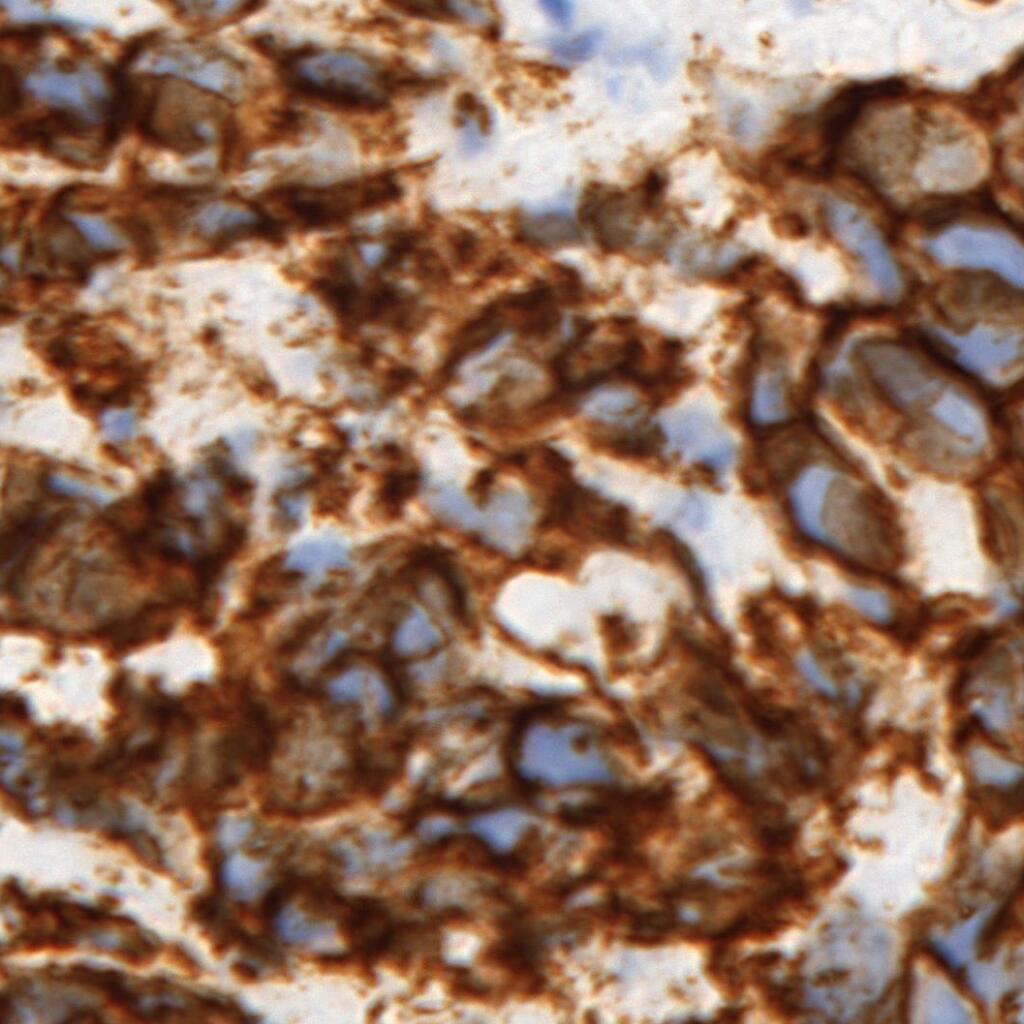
Breast cancer tissue stained for HER2.
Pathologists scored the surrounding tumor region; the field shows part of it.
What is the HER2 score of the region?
Region's HER2 IHC score: 3+ (positive).